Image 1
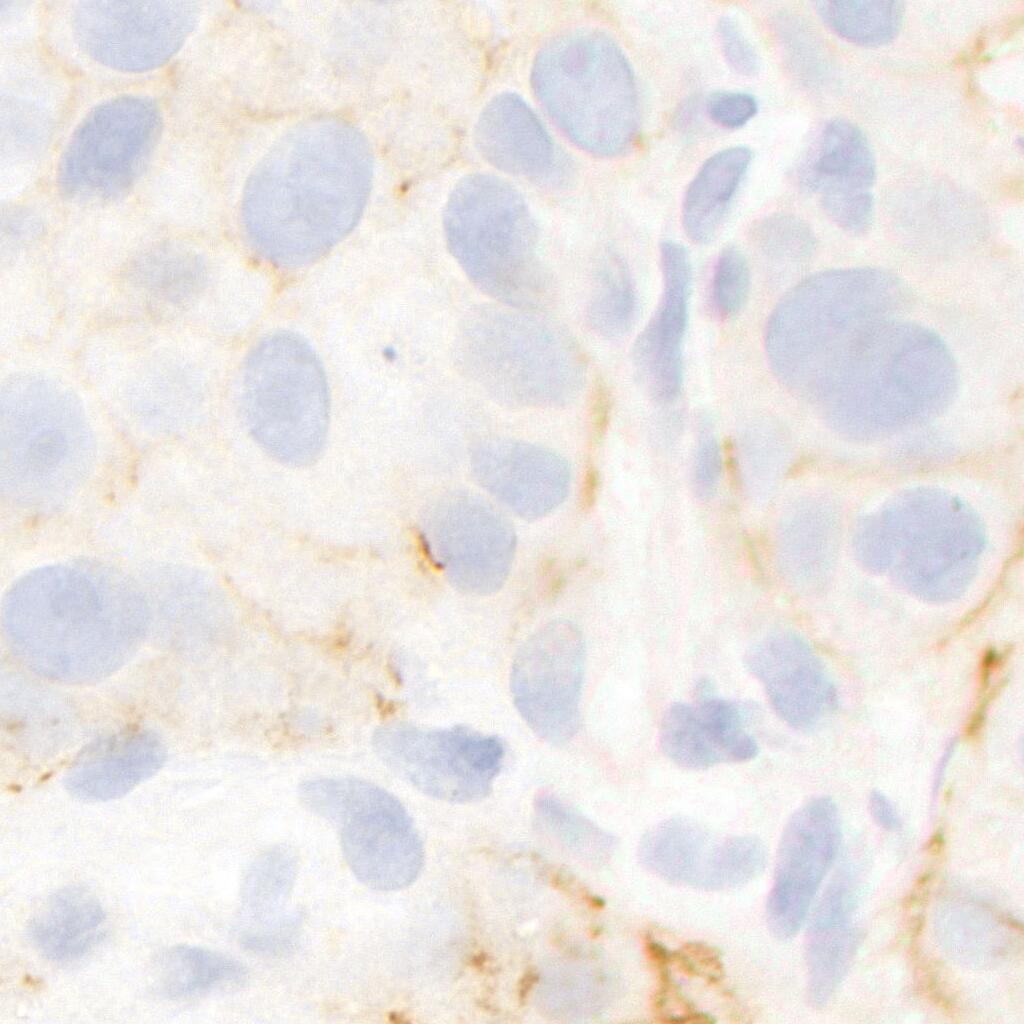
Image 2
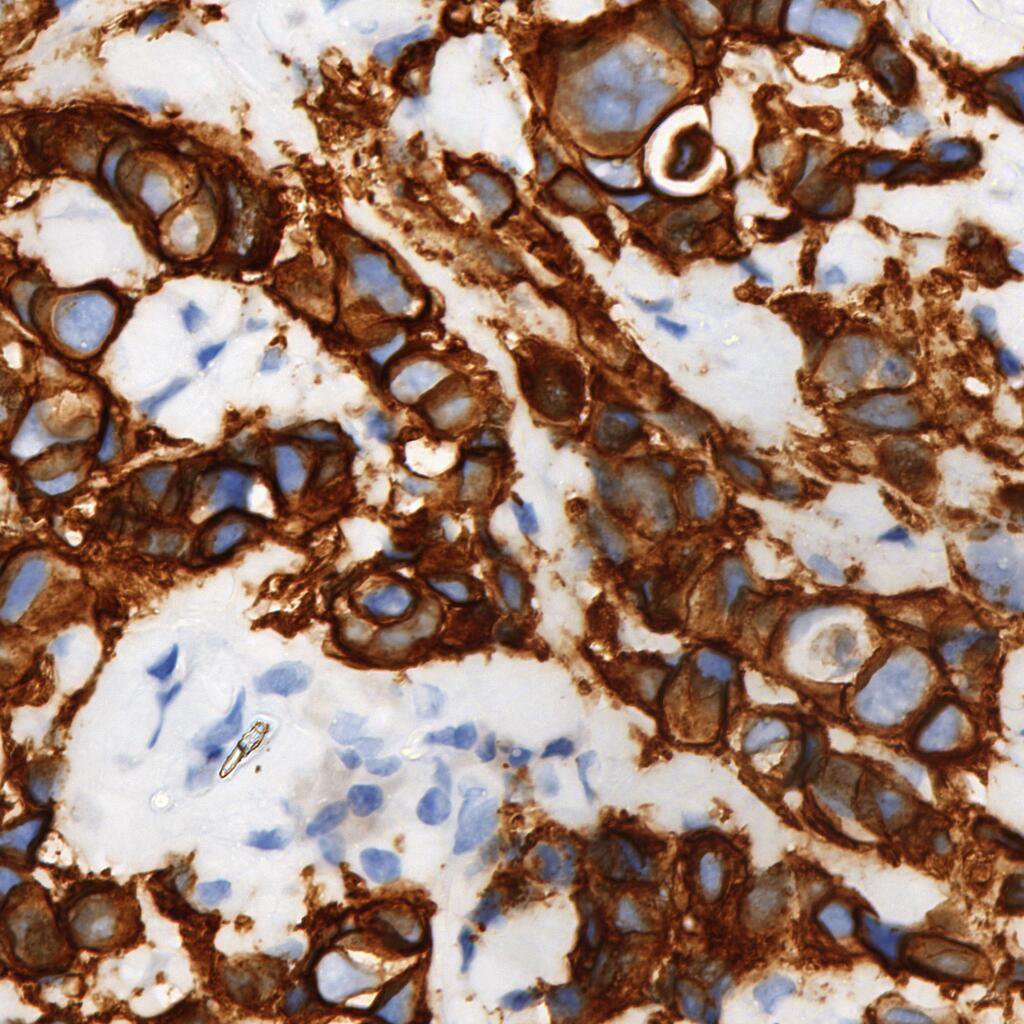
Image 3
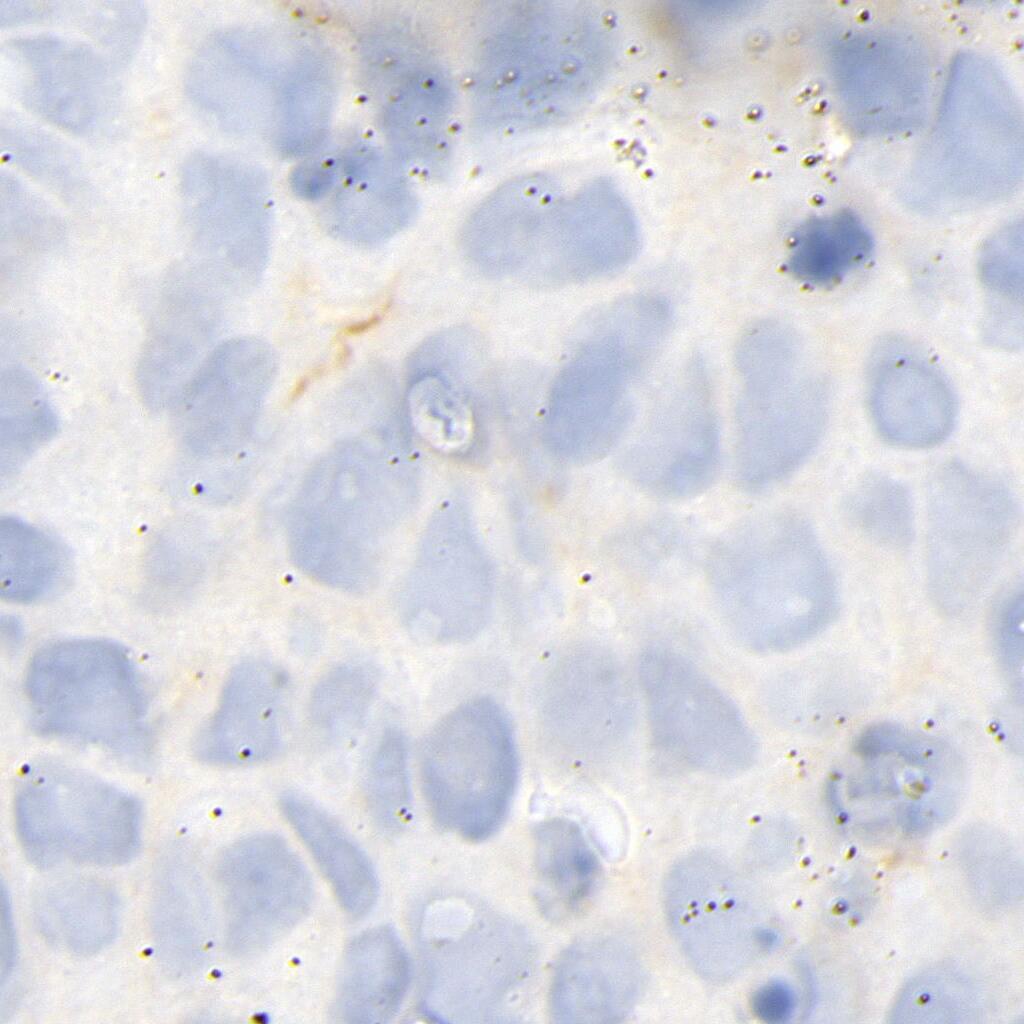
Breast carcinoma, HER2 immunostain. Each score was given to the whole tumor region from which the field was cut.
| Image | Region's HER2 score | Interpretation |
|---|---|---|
| 1 | 1+ | negative |
| 2 | 3+ | positive |
| 3 | 0 | negative |